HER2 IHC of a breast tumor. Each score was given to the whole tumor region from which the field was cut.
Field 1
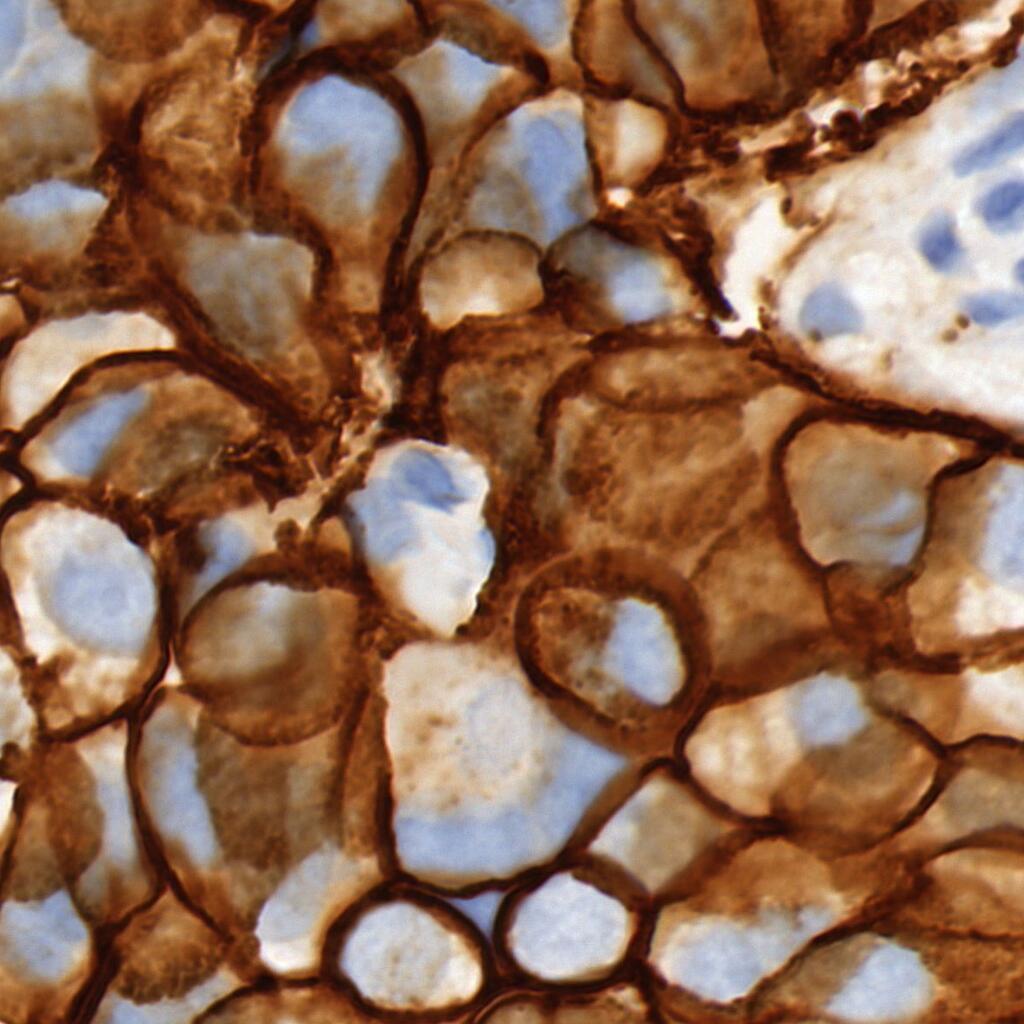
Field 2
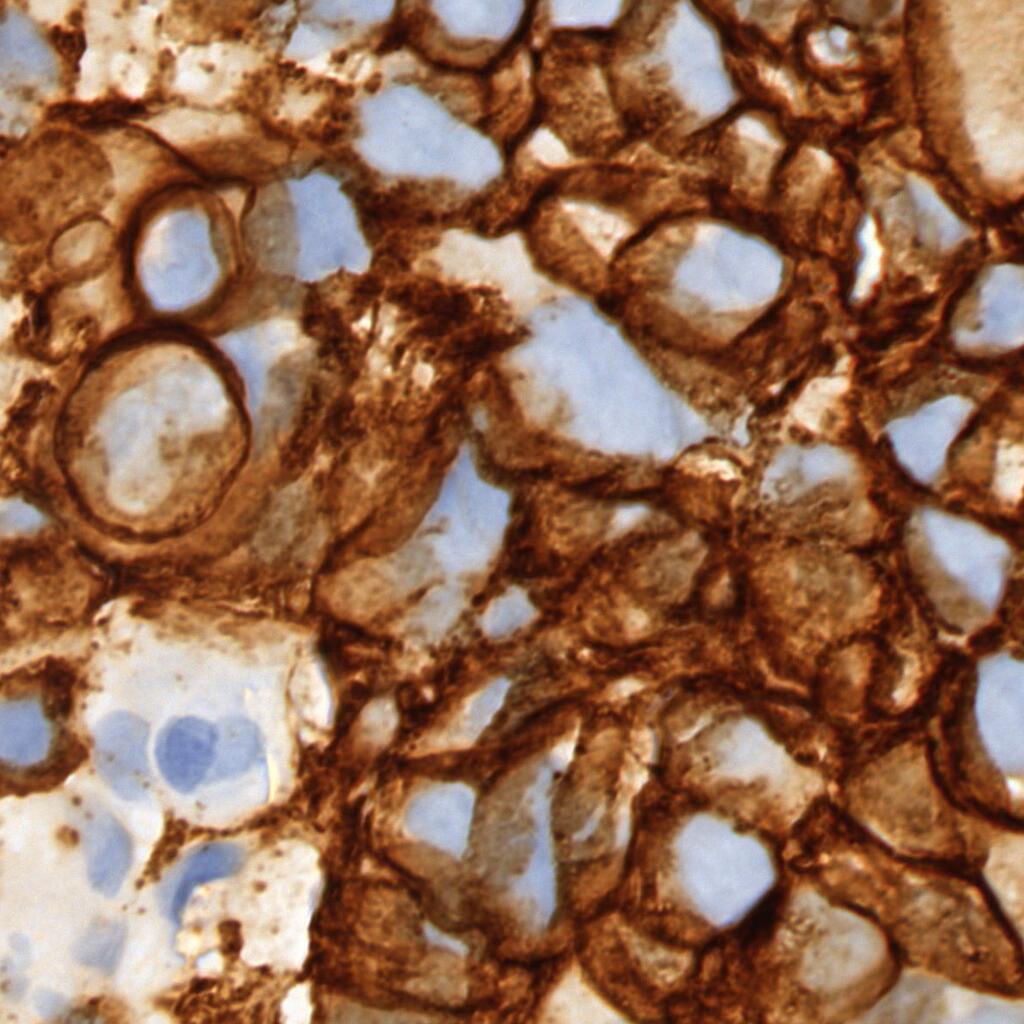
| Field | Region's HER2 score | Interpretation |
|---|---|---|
| 1 | 3+ | positive |
| 2 | 3+ | positive |